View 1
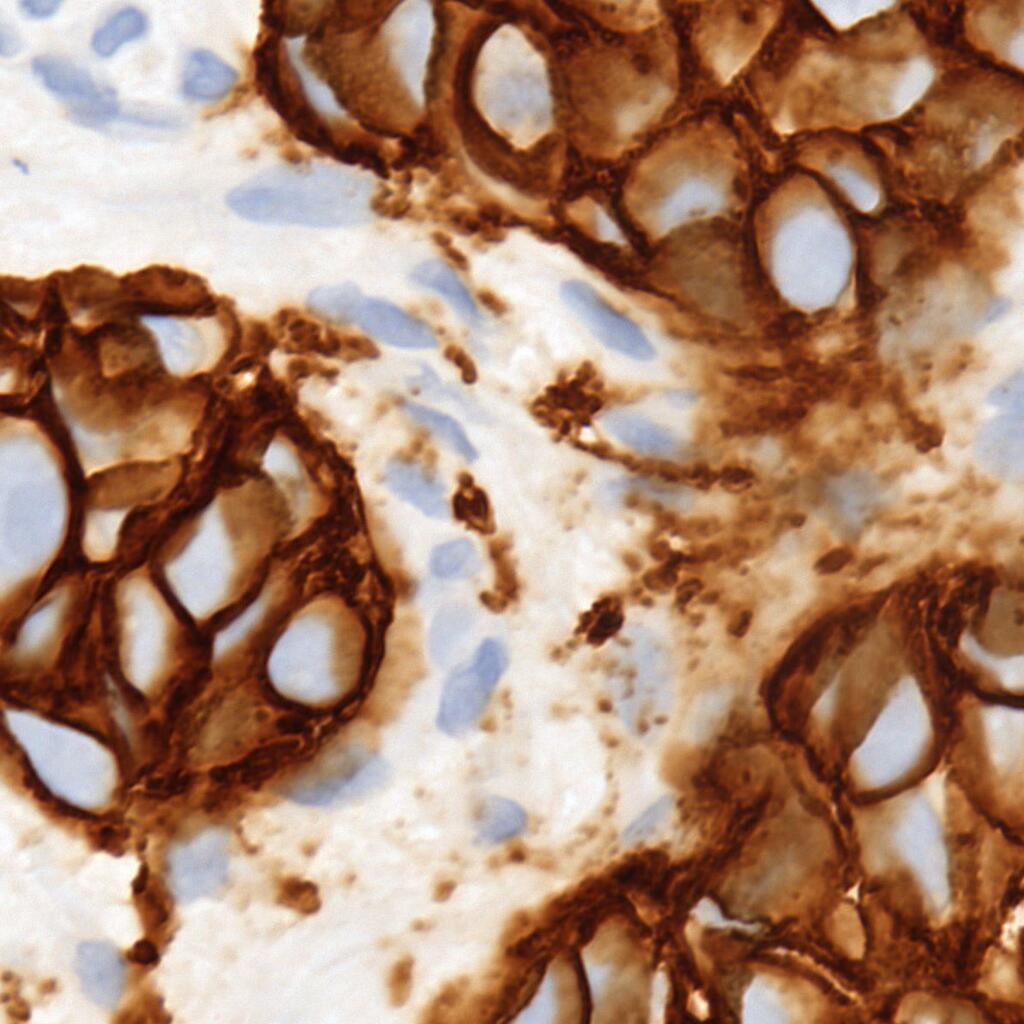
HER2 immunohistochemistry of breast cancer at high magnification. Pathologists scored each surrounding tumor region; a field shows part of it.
{"region_her2_ihc_score": "3+", "interpretation": "positive"}
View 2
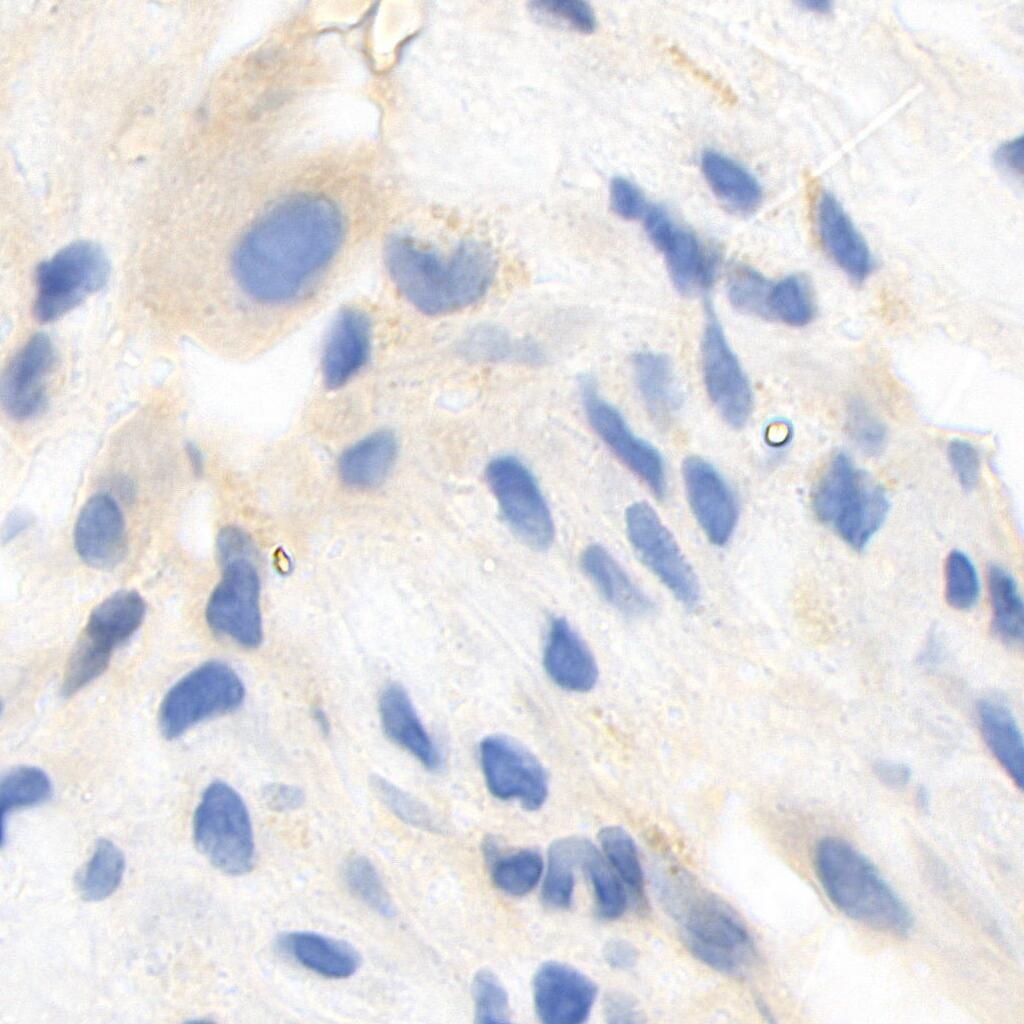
{"region_her2_ihc_score": "0", "interpretation": "negative"}